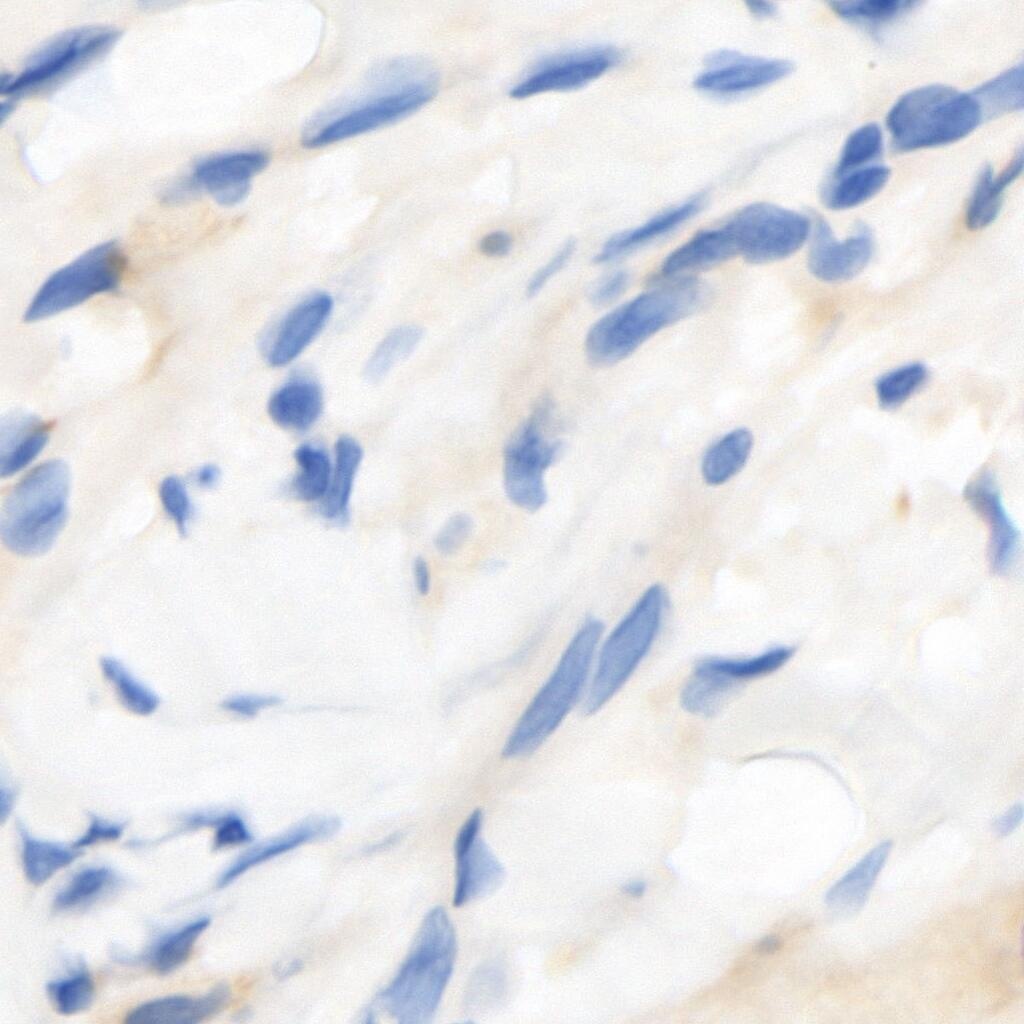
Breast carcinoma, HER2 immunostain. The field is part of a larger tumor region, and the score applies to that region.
The region scores 0, which is negative. A patient's HER2 score is read over the whole tumor, not one field.